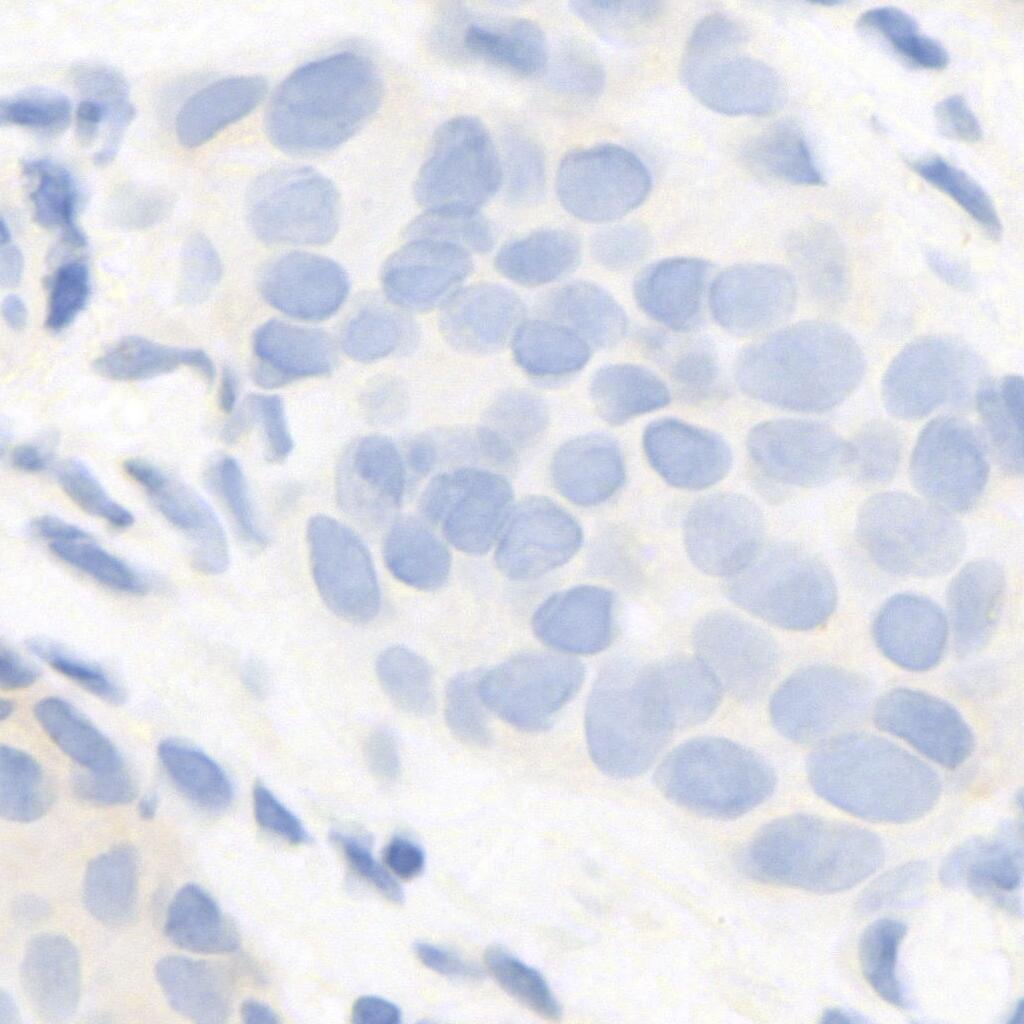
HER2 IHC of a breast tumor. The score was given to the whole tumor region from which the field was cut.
The region is negative for HER2 by immunohistochemistry (score 0).